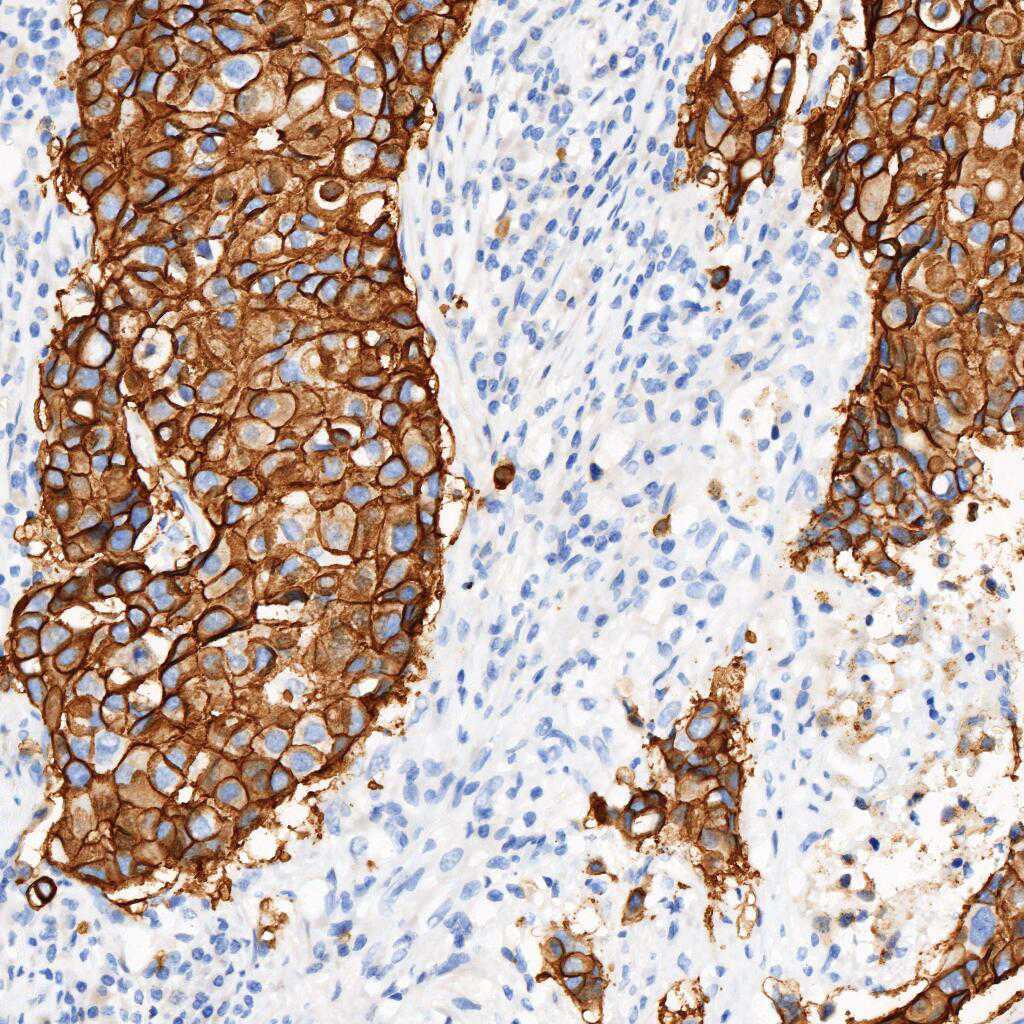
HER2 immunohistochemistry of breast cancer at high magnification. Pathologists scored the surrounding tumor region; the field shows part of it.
IHC score of the tumor region: 3+, positive. This score means strong, complete circumferential membrane staining in more than 10% of tumor cells. A patient's HER2 score is read over the whole tumor, not one field.